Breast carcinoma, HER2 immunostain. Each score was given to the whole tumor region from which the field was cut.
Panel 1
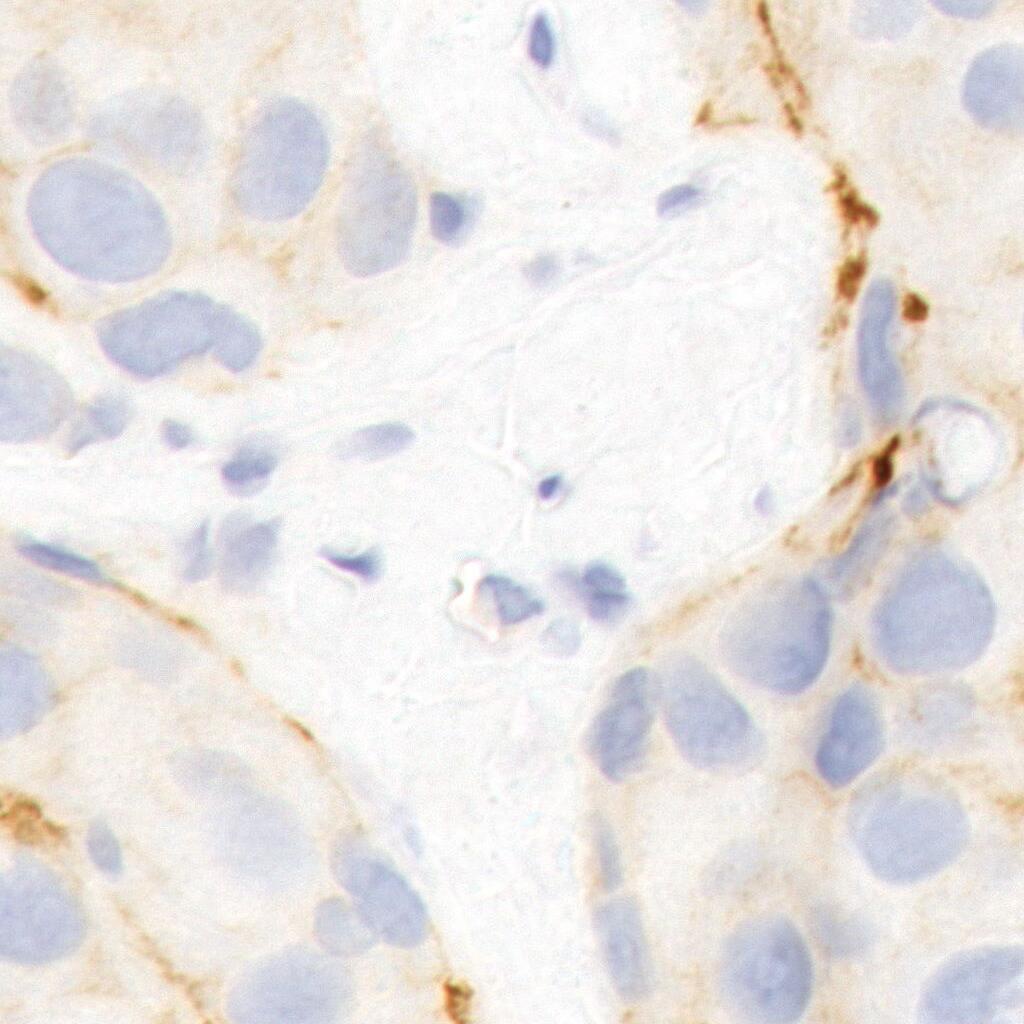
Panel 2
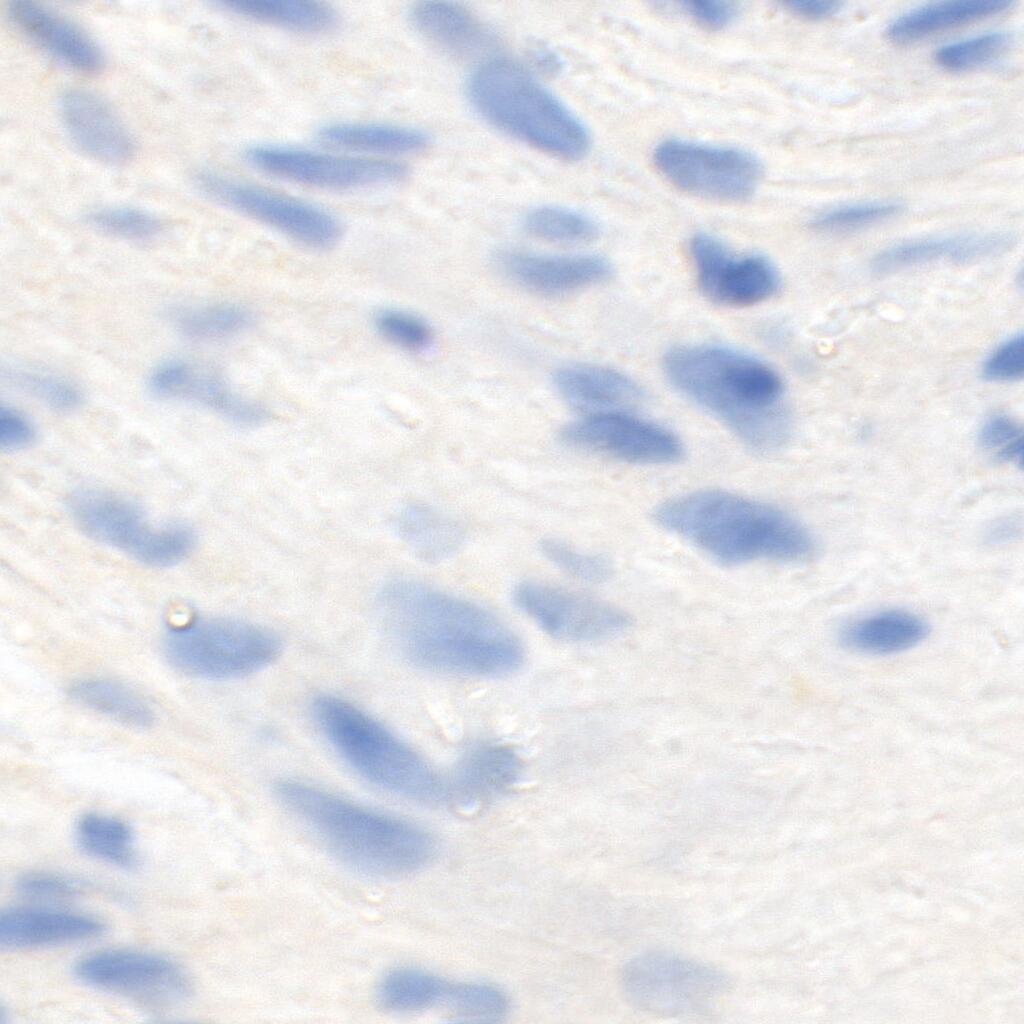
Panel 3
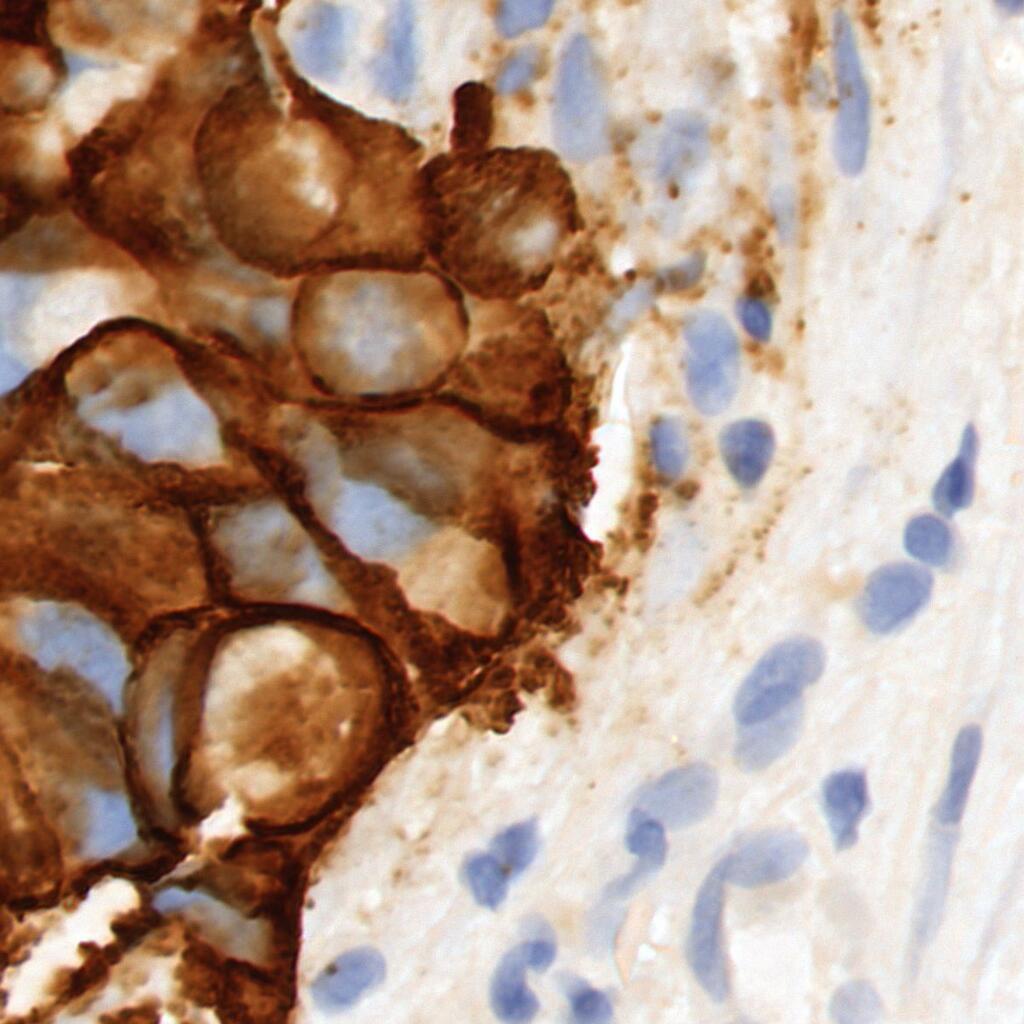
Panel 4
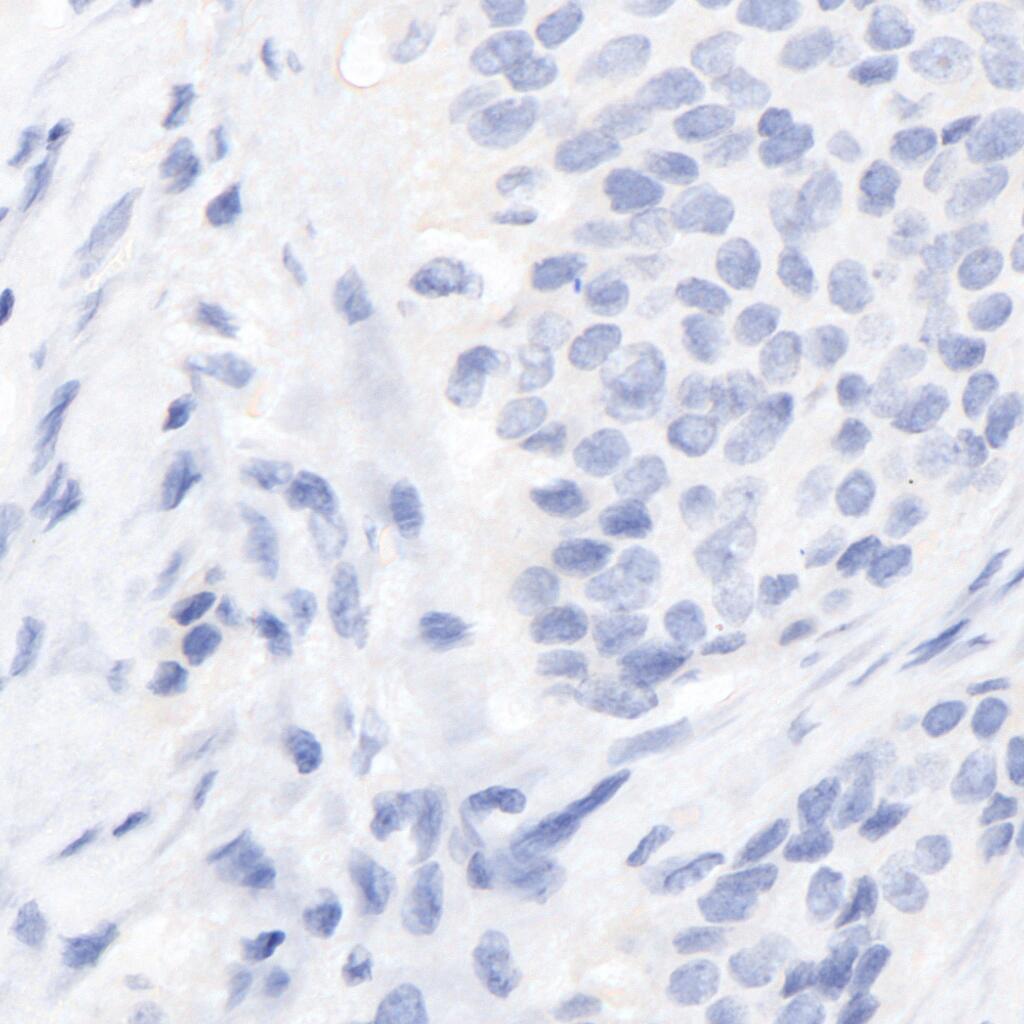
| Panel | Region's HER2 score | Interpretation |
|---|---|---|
| 1 | 1+ | negative |
| 2 | 0 | negative |
| 3 | 3+ | positive |
| 4 | 0 | negative |